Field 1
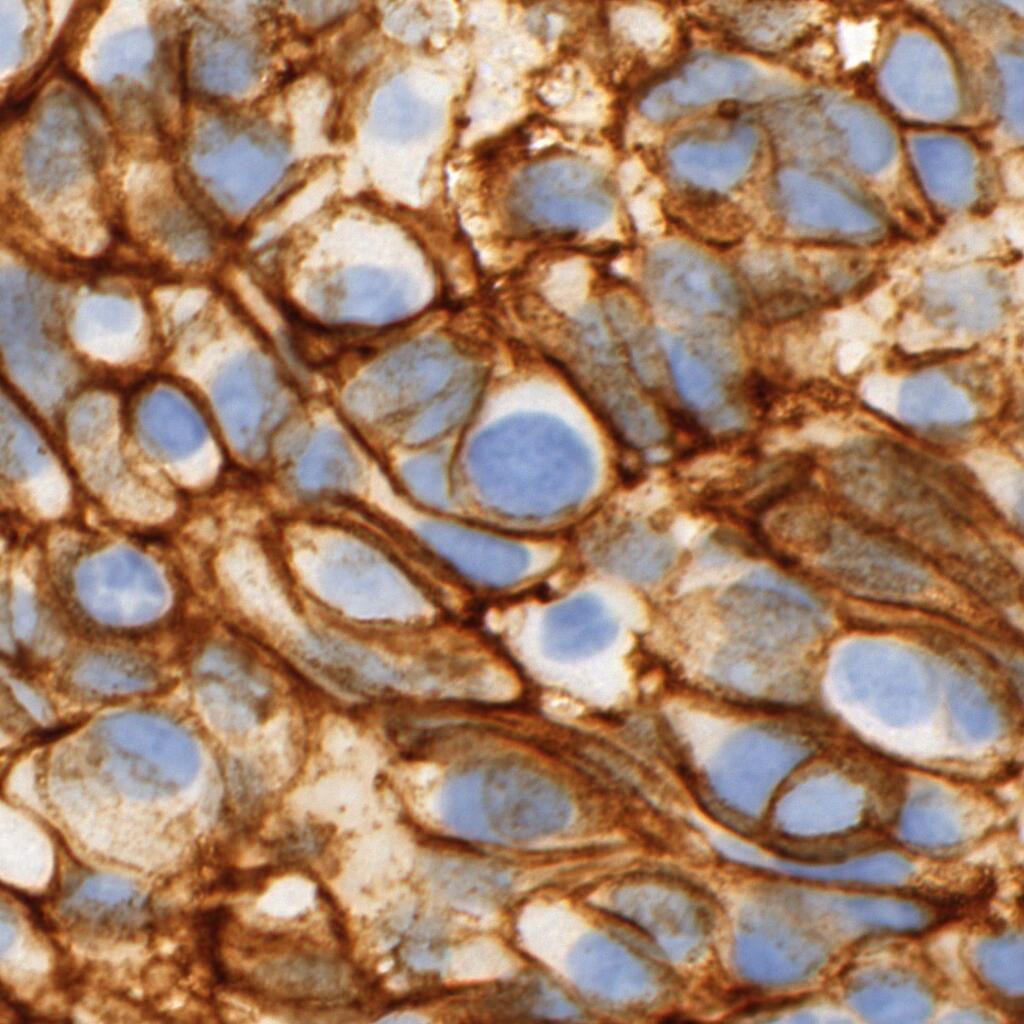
Breast carcinoma, HER2 immunostain.
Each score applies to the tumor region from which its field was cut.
IHC score of the tumor region: 3+, positive. This score means strong, complete circumferential membrane staining in more than 10% of tumor cells.
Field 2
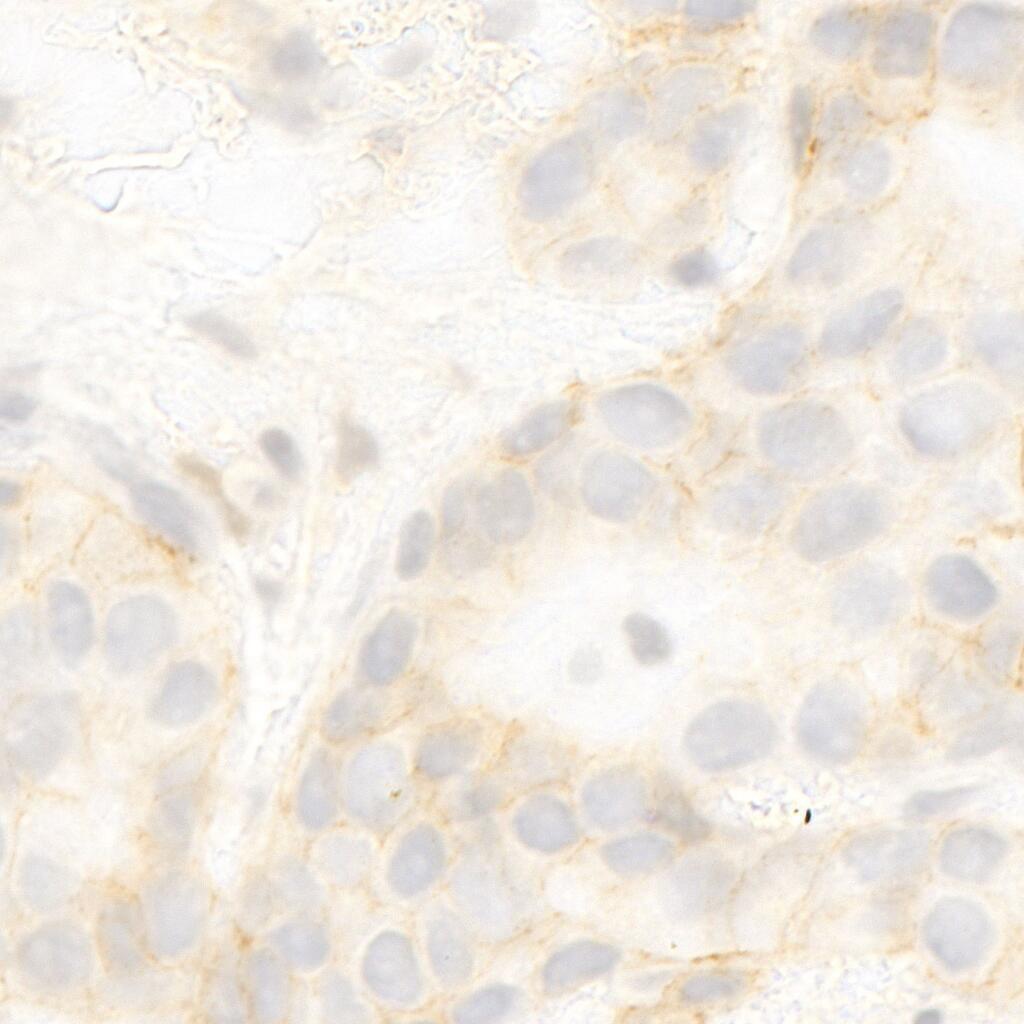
The region scores 1+, a score defined as faint or weak, incomplete membrane staining. The result is negative.
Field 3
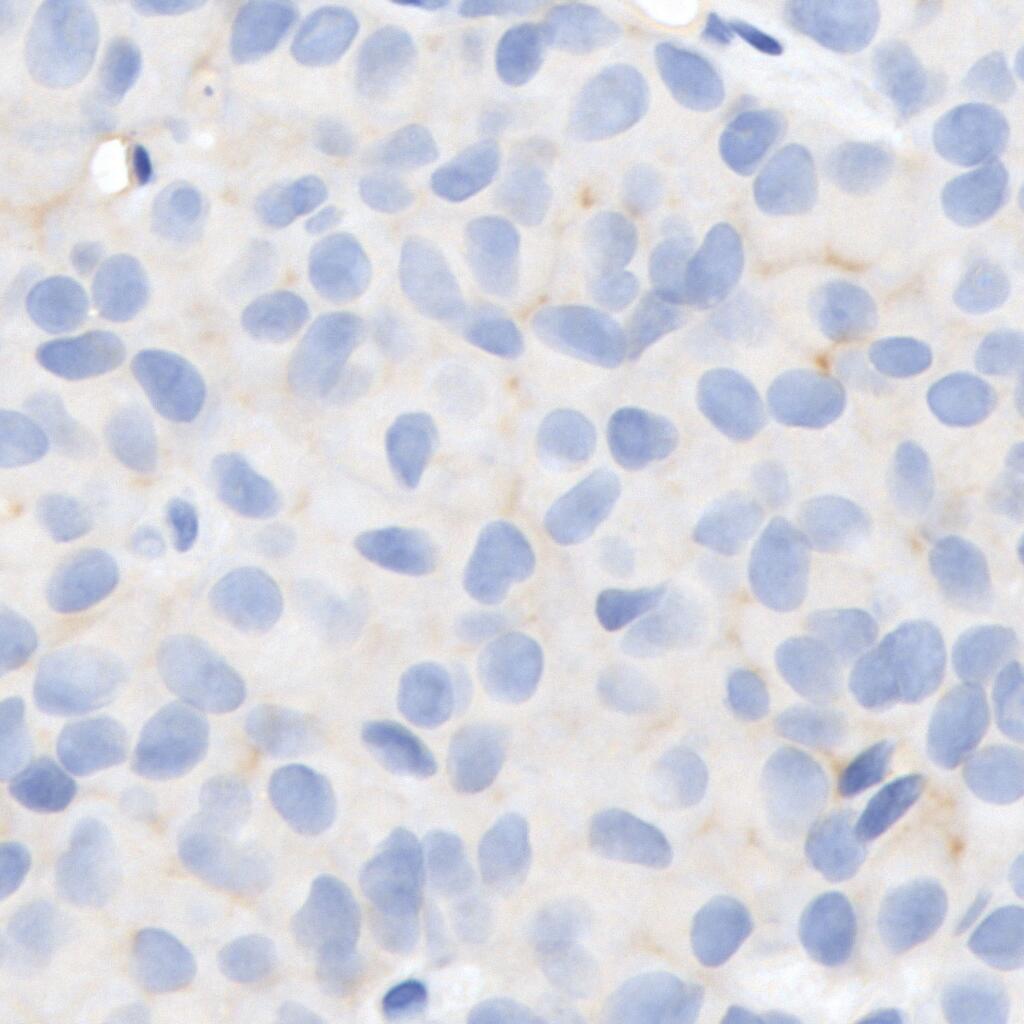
The region scores 0, which is negative.
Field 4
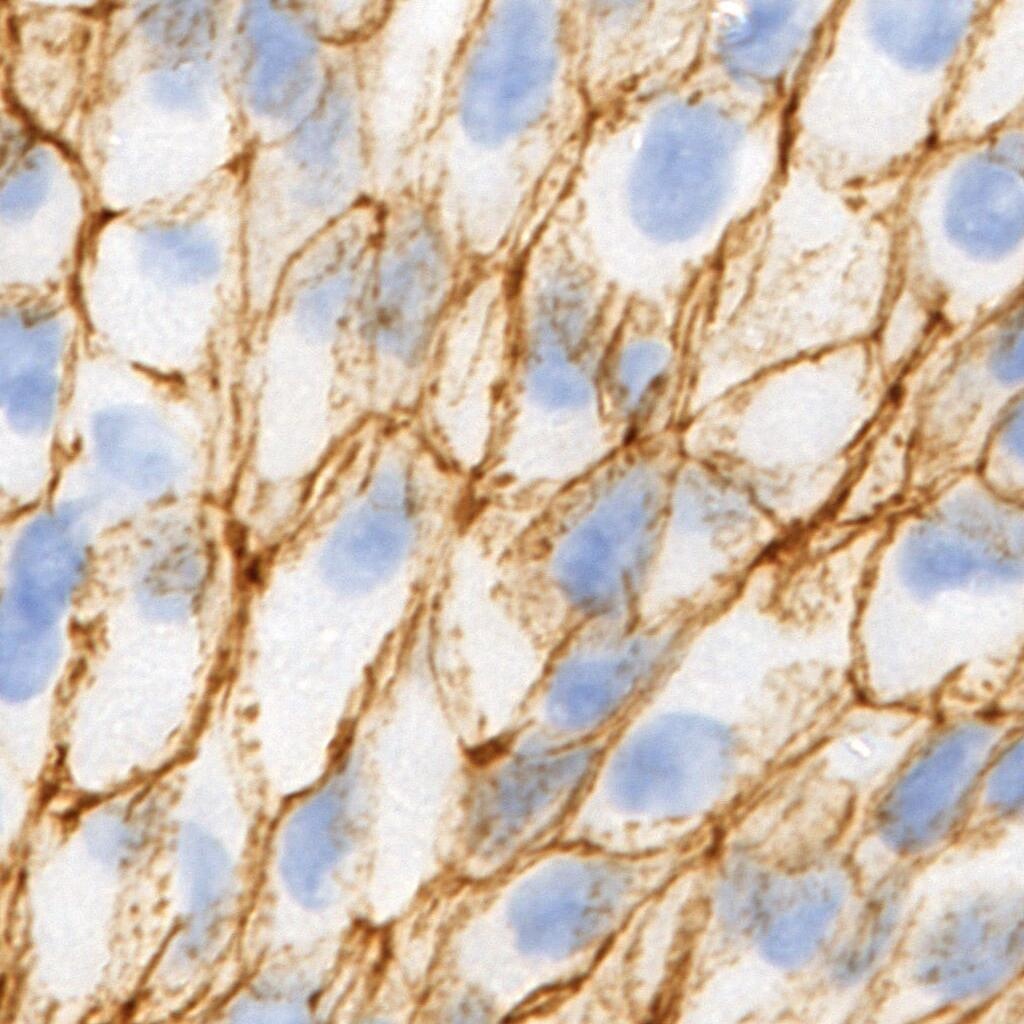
Region's HER2 IHC score: 2+, equivocal.